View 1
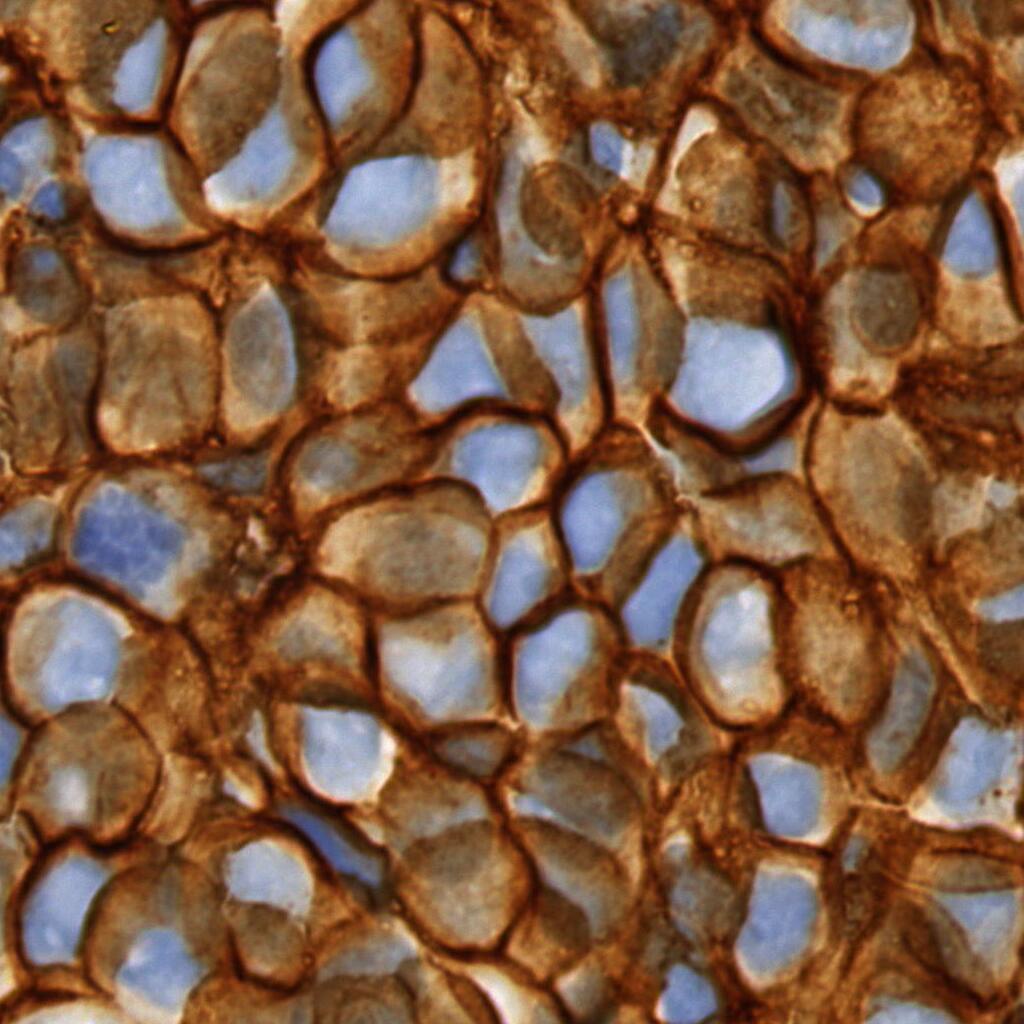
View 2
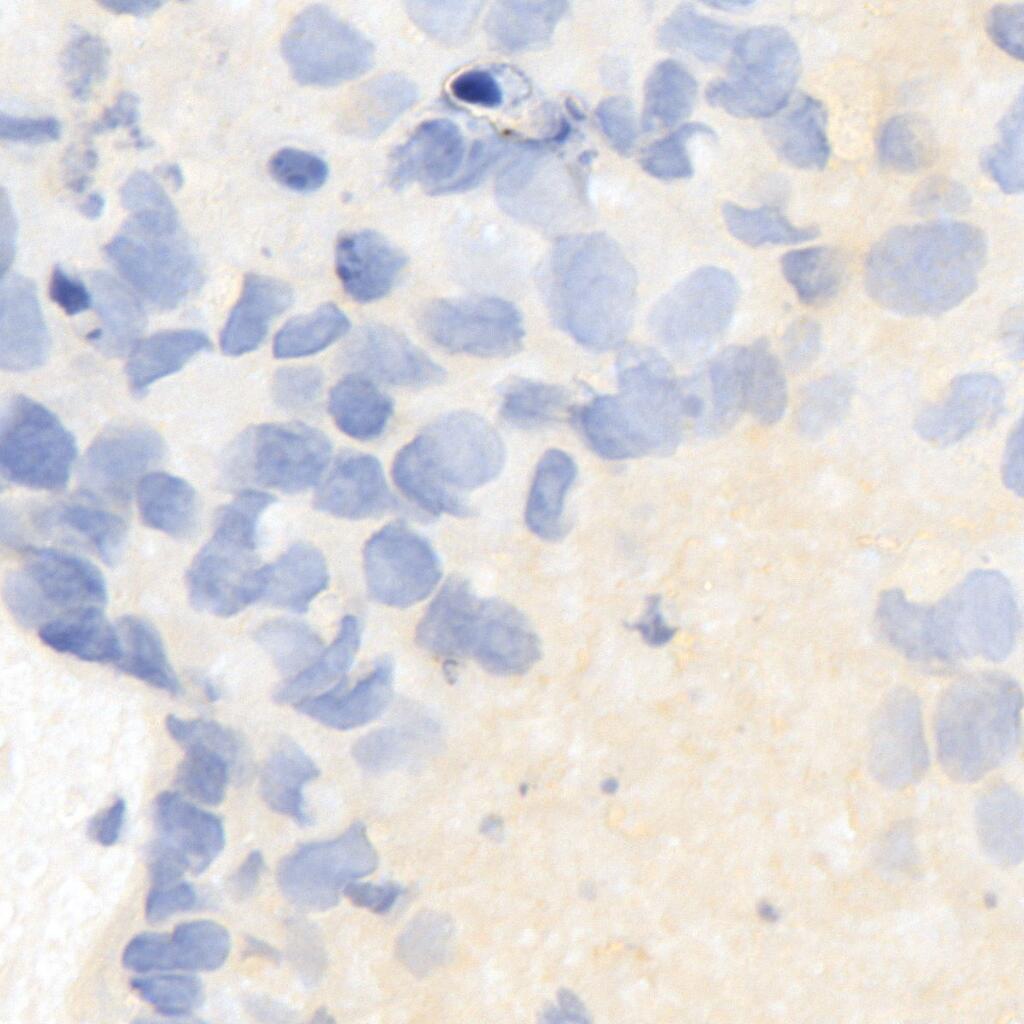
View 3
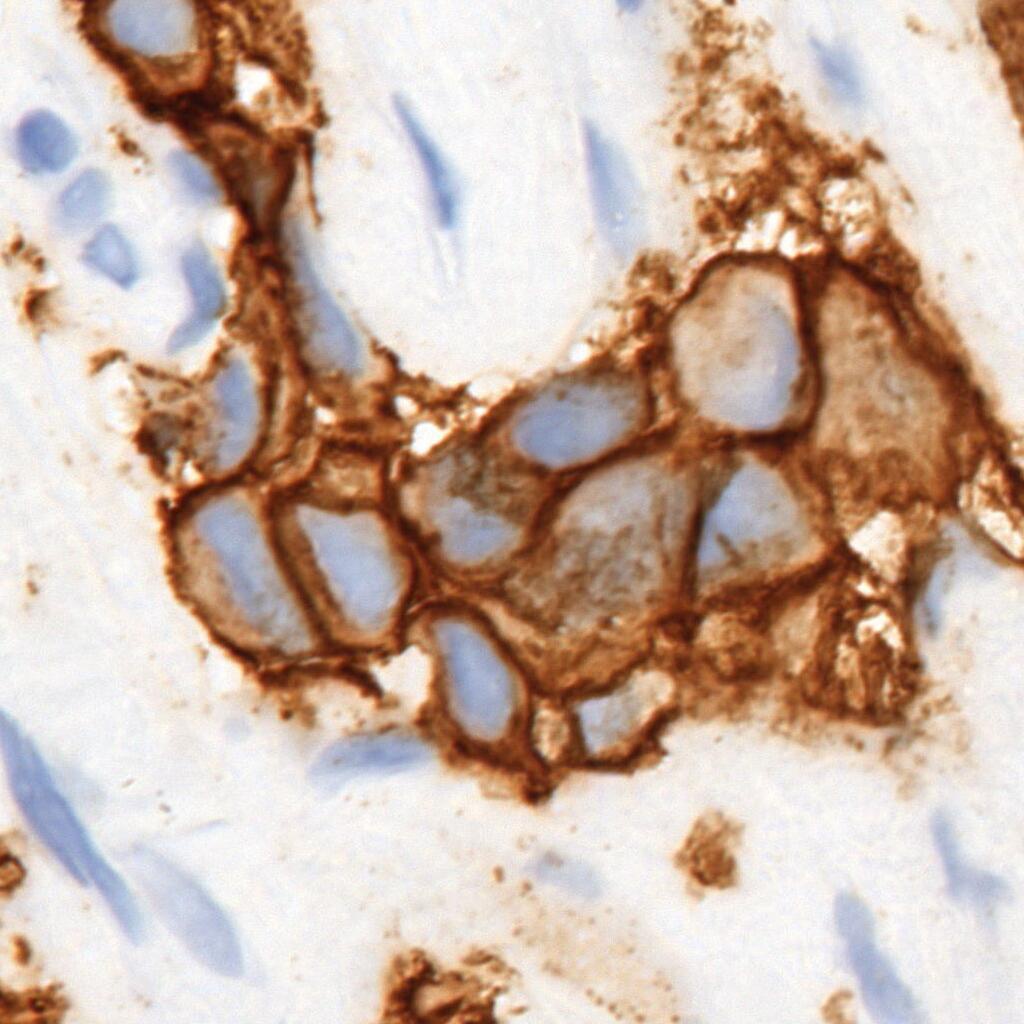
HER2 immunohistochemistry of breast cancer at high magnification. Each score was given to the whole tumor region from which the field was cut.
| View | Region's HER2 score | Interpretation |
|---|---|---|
| 1 | 3+ | positive |
| 2 | 0 | negative |
| 3 | 3+ | positive |